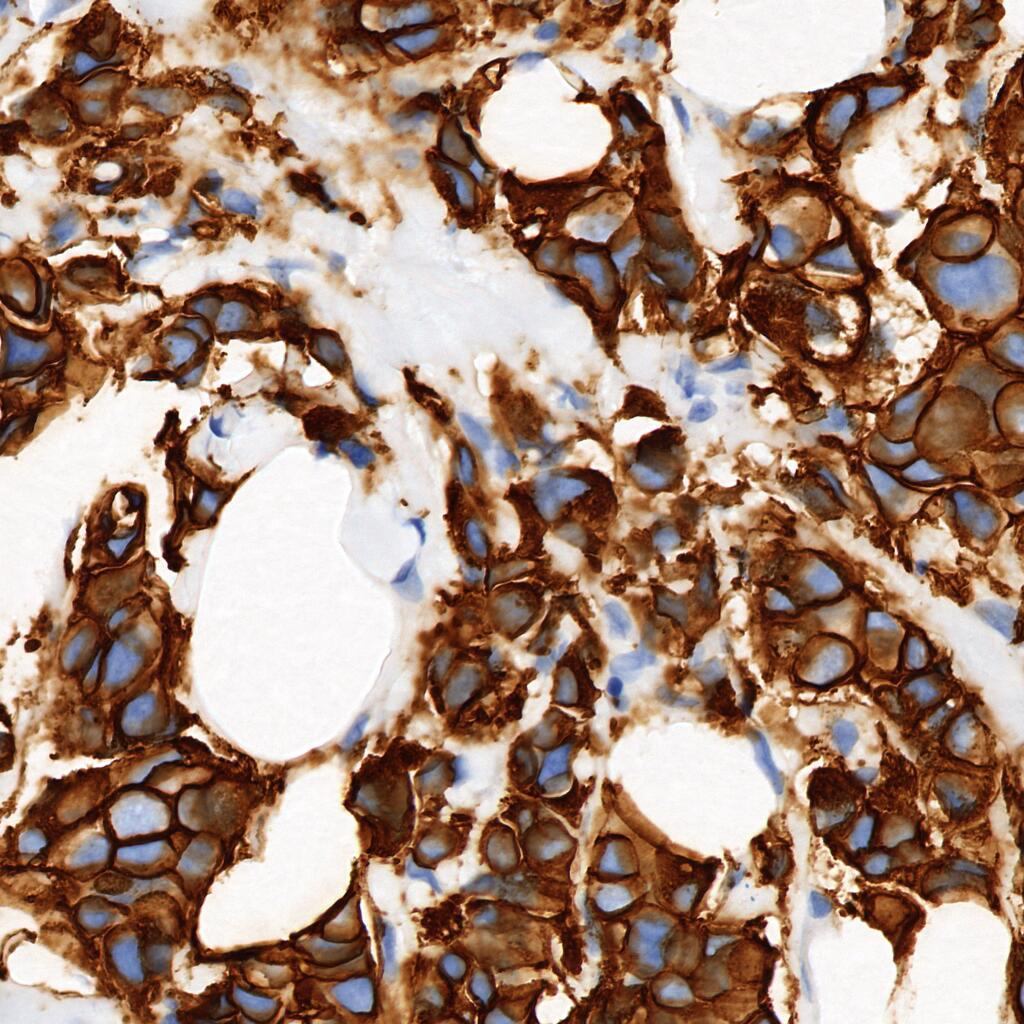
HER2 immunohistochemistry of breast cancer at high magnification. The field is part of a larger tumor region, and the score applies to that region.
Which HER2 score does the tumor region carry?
The region scores 3+, a score defined as strong, complete circumferential membrane staining in more than 10% of tumor cells. The result is positive.